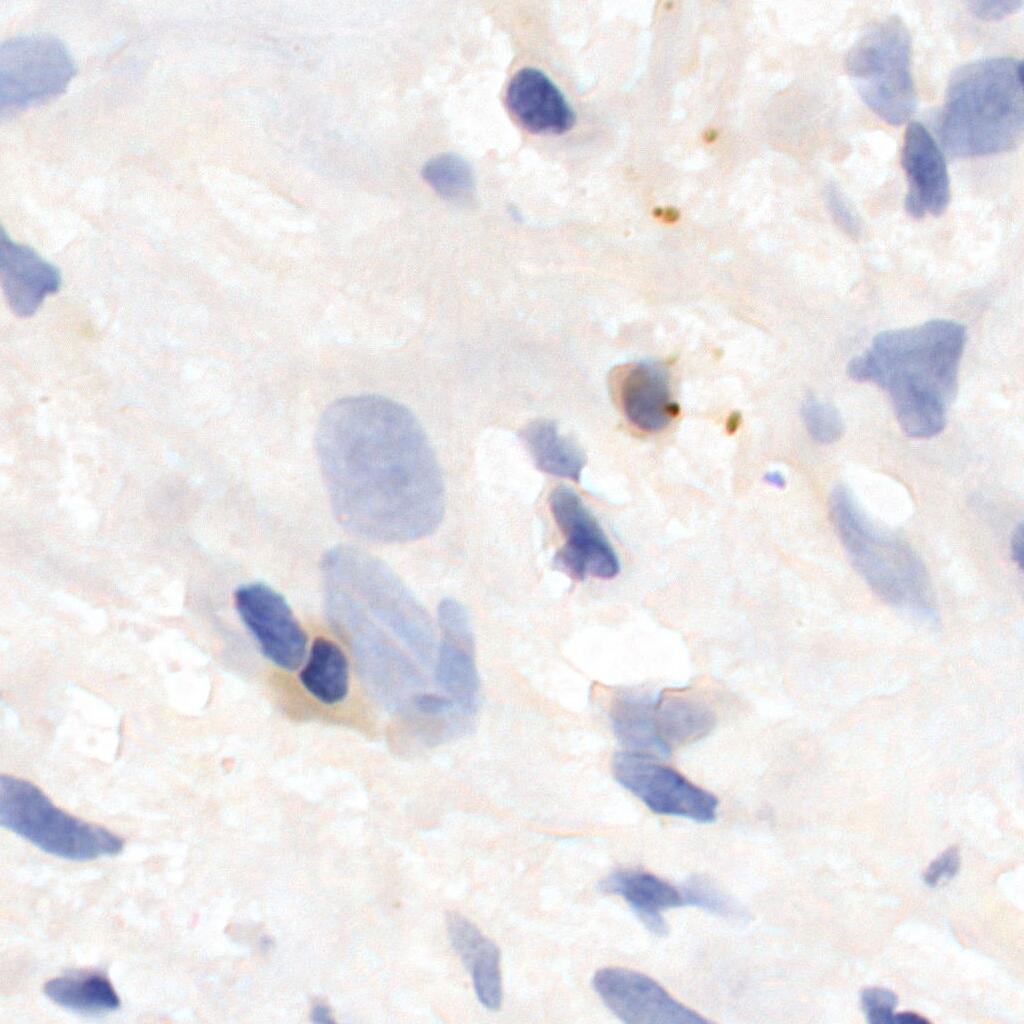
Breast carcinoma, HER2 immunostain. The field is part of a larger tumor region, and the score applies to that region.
HER2 score of the region: 0, negative.